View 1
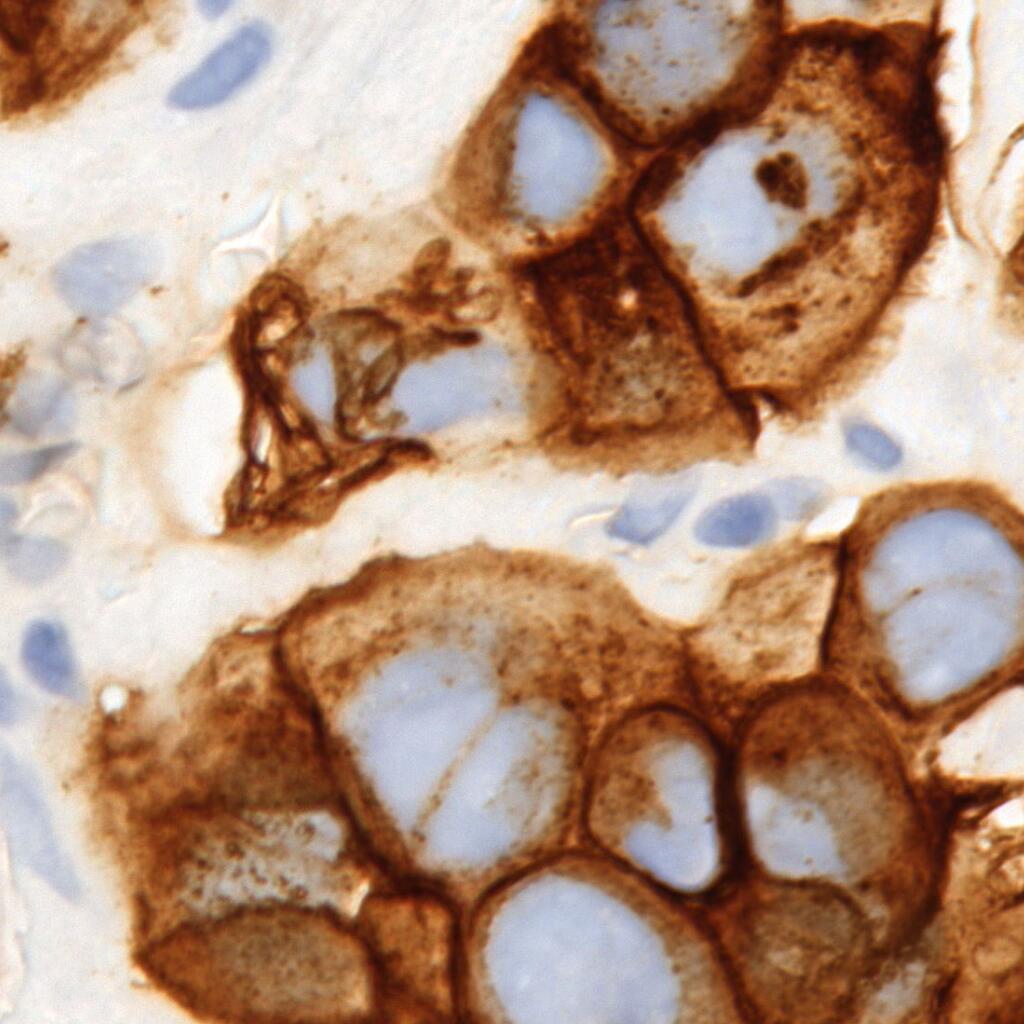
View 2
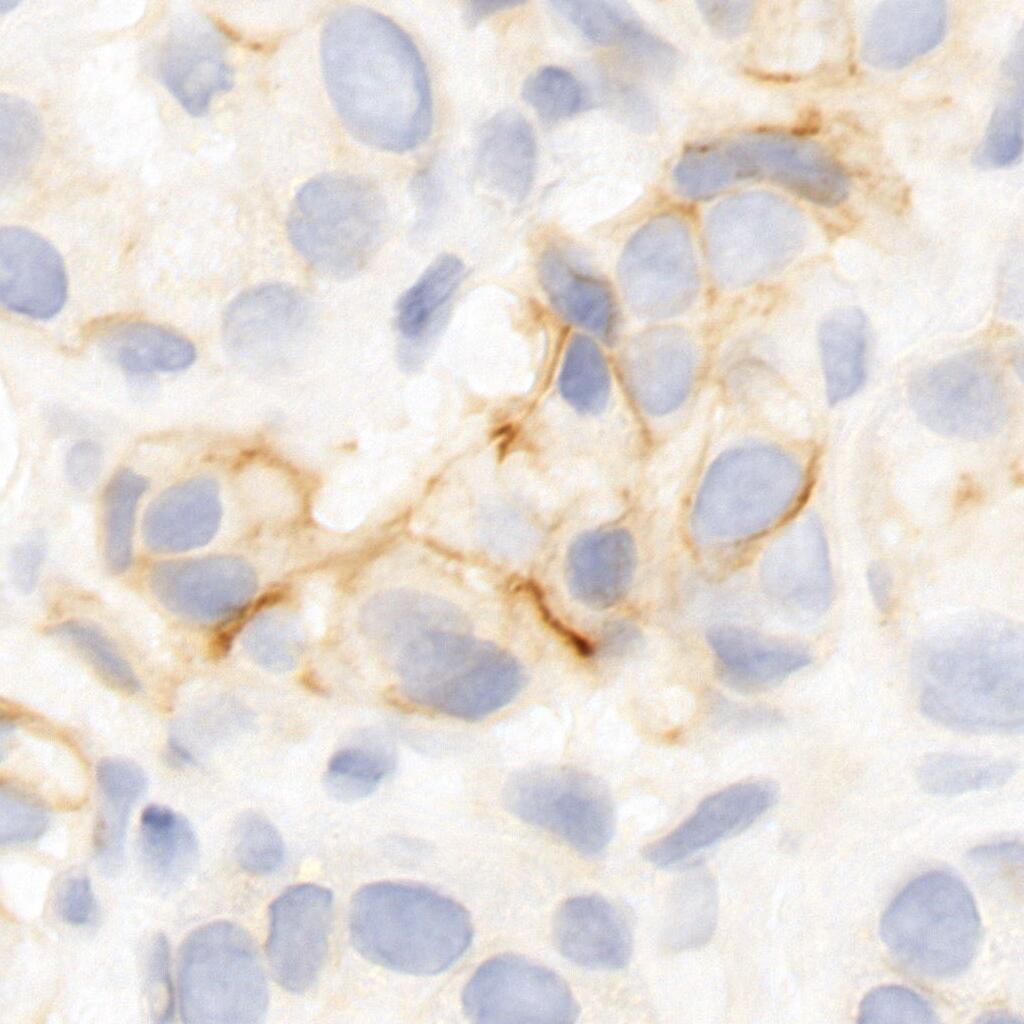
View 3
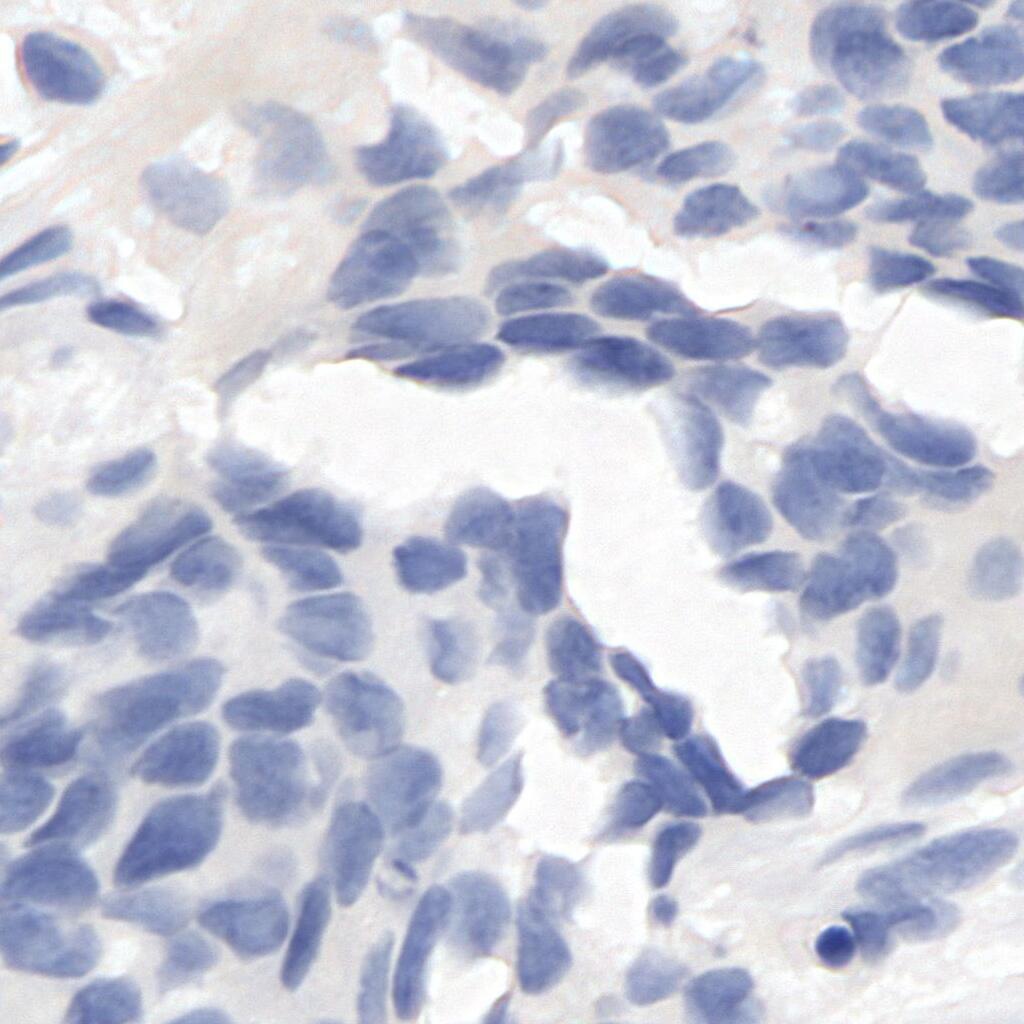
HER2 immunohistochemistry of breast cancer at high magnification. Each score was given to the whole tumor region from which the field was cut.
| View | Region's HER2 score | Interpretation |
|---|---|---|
| 1 | 3+ | positive |
| 2 | 1+ | negative |
| 3 | 0 | negative |